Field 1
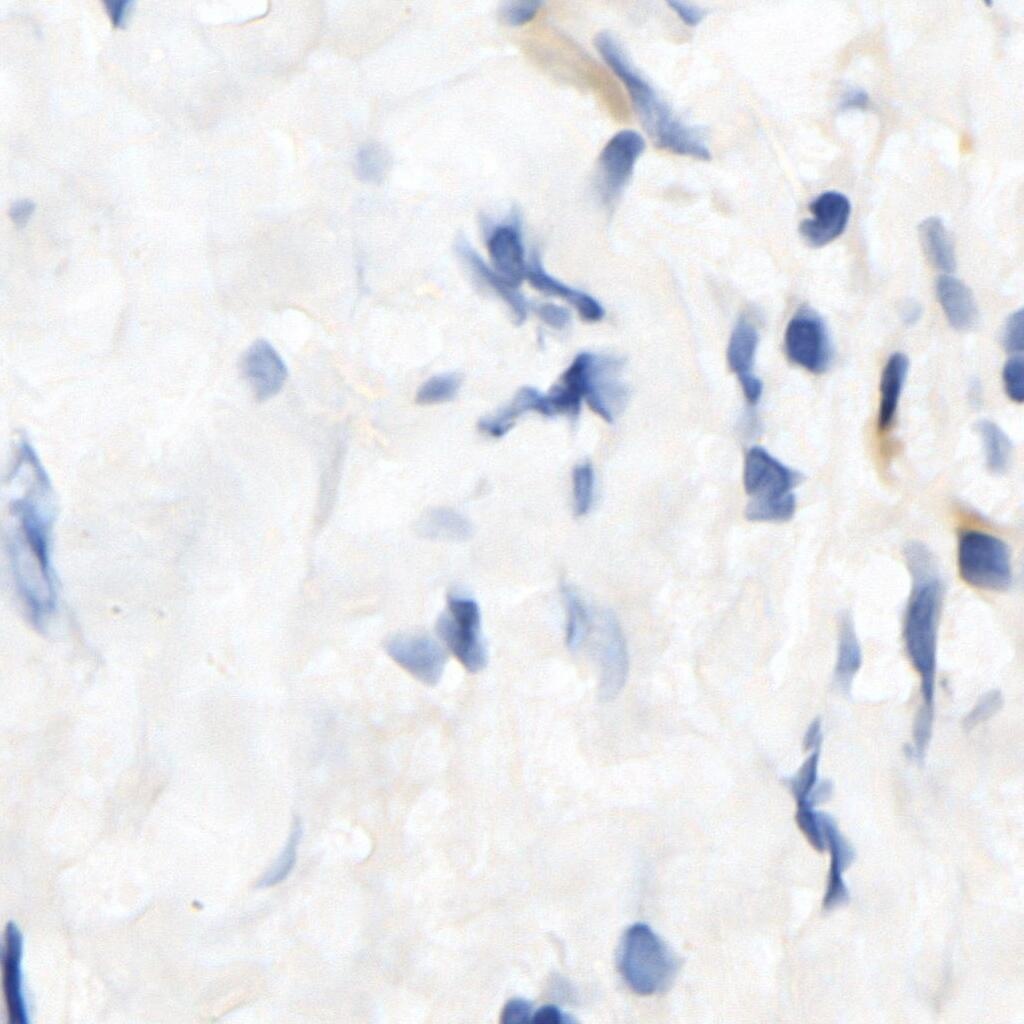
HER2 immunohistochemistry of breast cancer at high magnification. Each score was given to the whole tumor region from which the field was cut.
IHC score of the tumor region: 0, negative.
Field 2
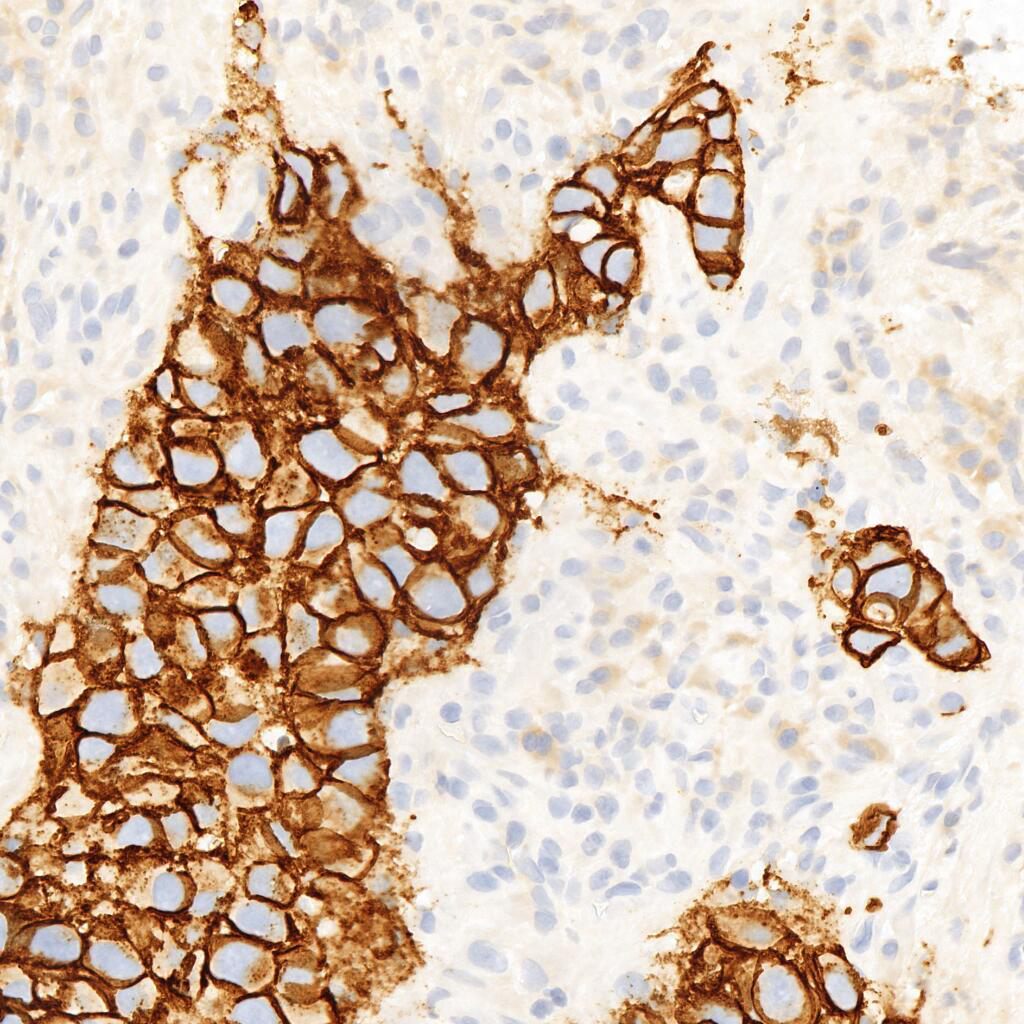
Region's HER2 IHC score: 3+, positive.